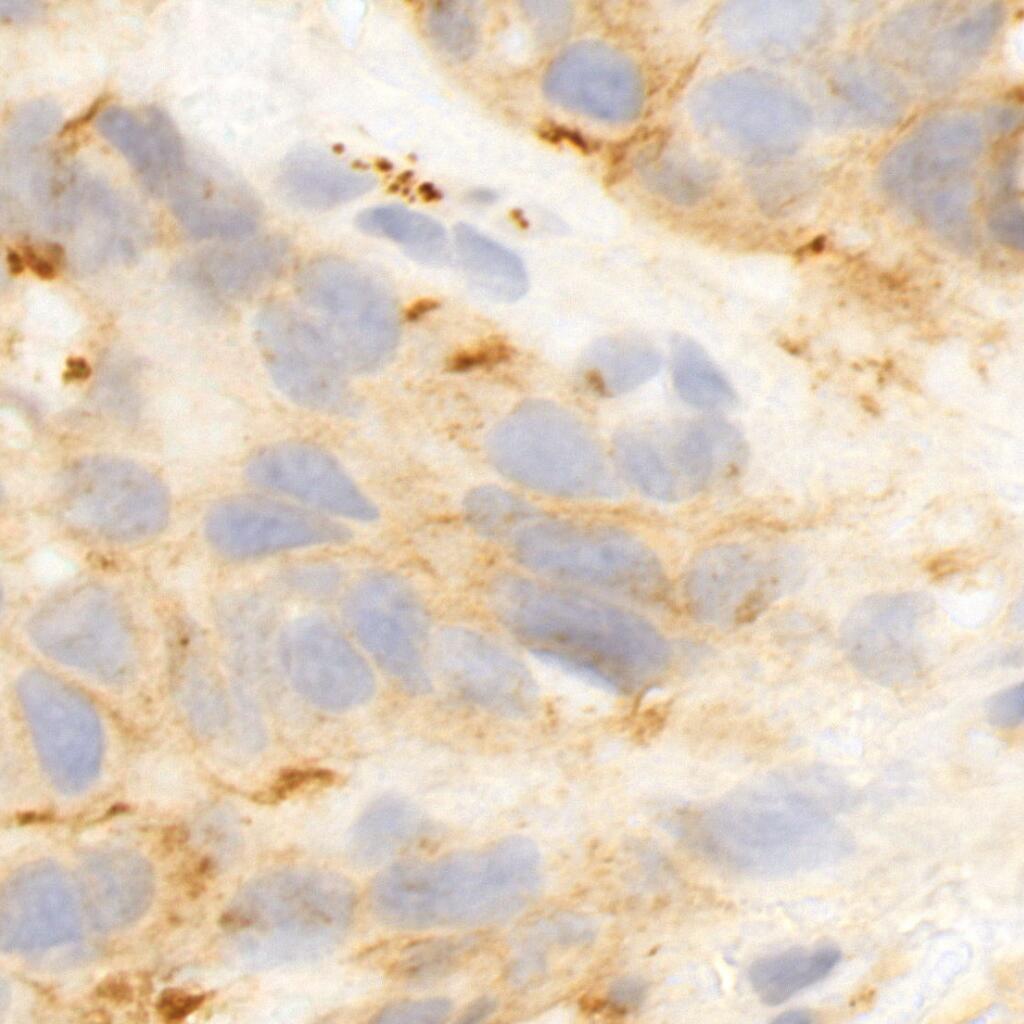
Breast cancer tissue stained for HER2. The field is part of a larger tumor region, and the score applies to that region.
Region's HER2 IHC score: 1+
Interpretation: negative